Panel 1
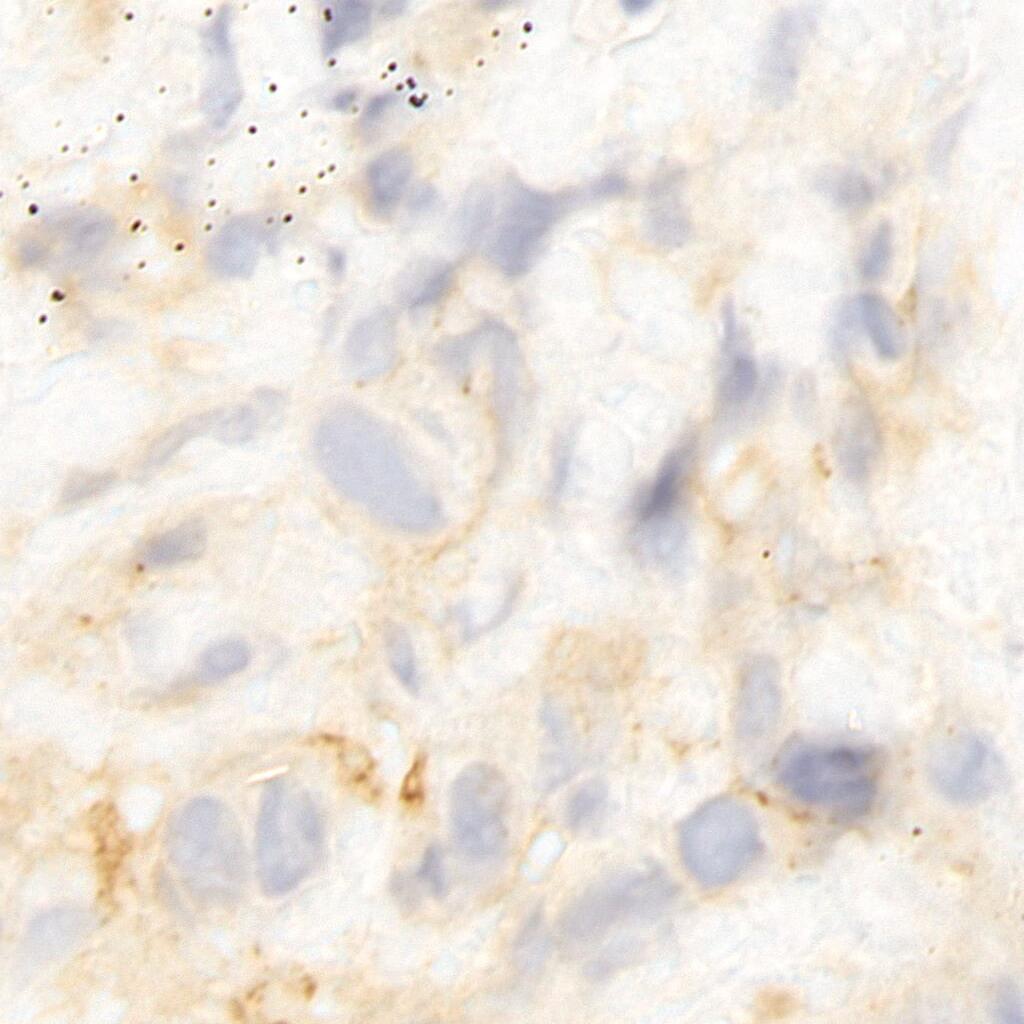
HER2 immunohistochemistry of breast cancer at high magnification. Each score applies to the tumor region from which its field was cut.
The region scores 1+, a score defined as faint or weak, incomplete membrane staining. The result is negative.
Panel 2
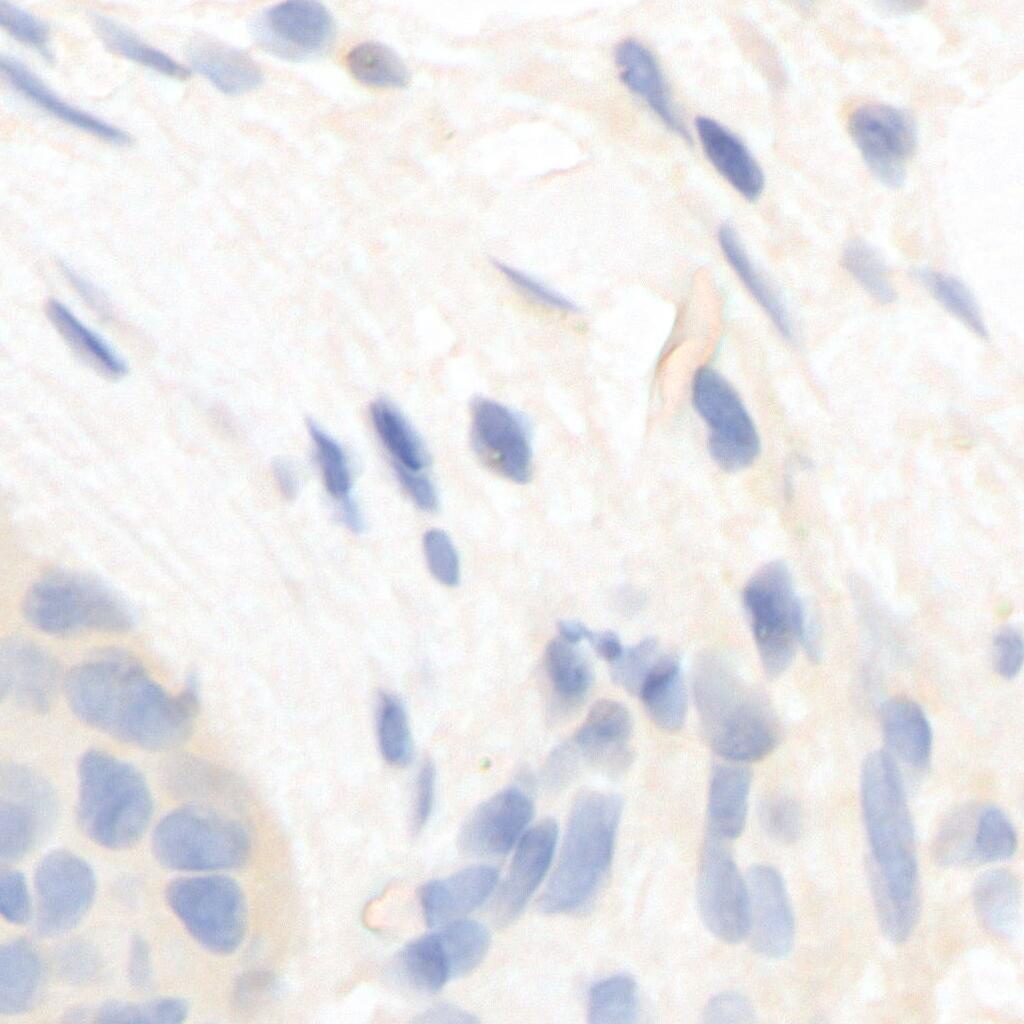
The region scores 0, which is negative.
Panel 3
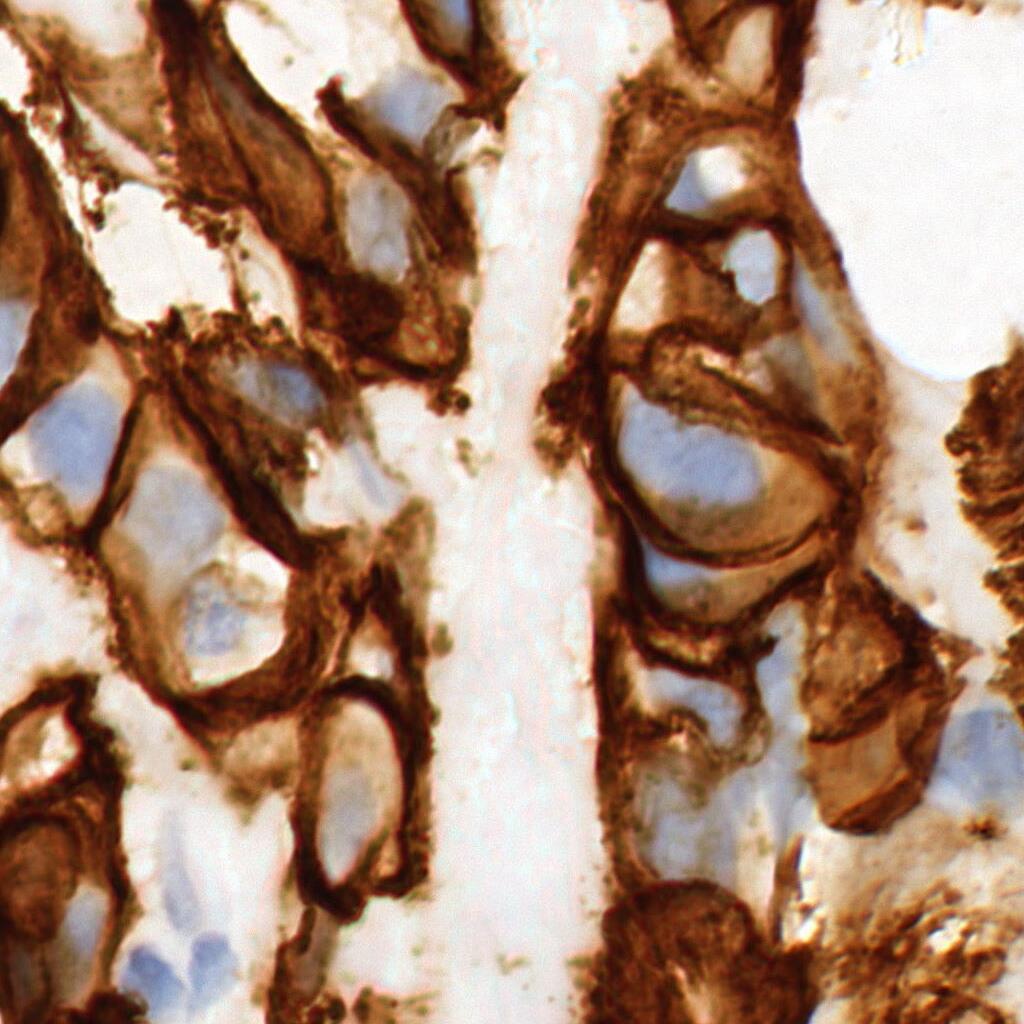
HER2 score of the region: 3+ (positive).
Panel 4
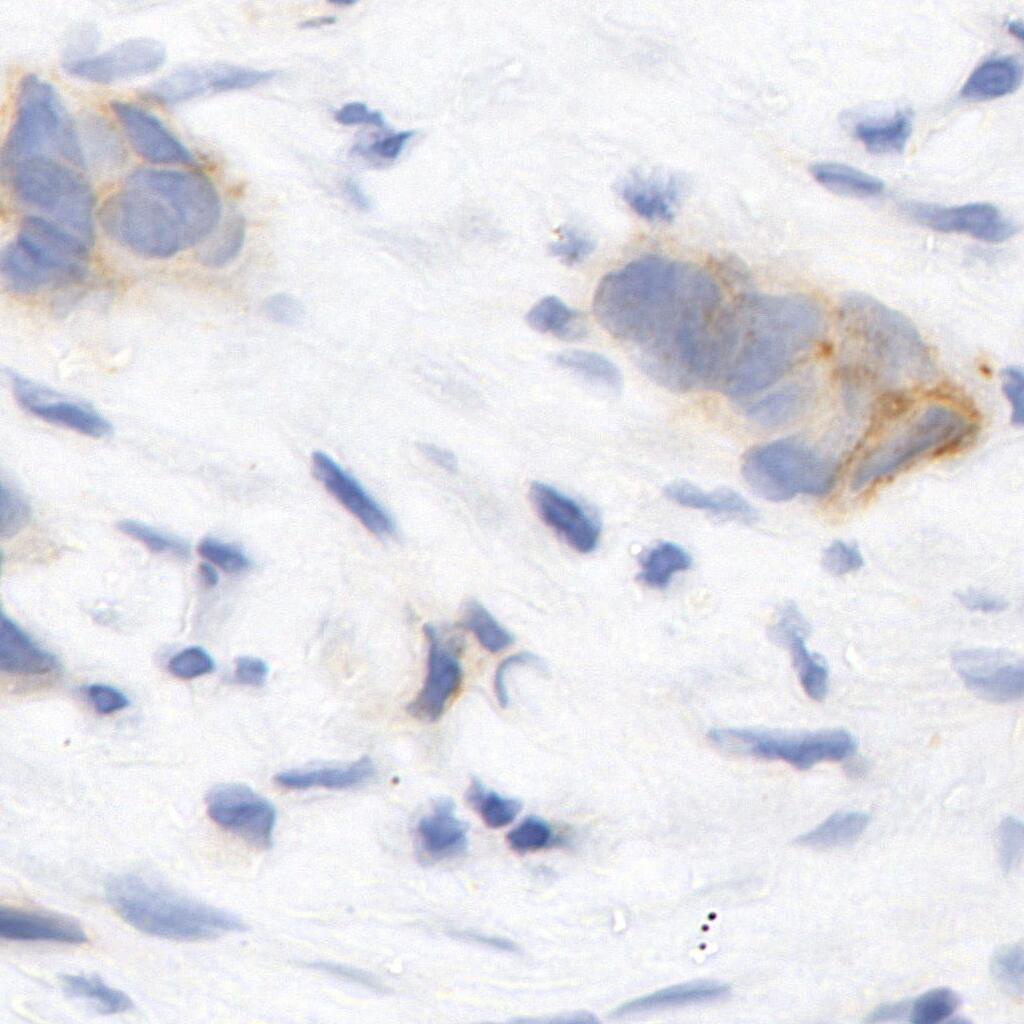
The region scores 1+, a score defined as faint or weak, incomplete membrane staining. The result is negative.